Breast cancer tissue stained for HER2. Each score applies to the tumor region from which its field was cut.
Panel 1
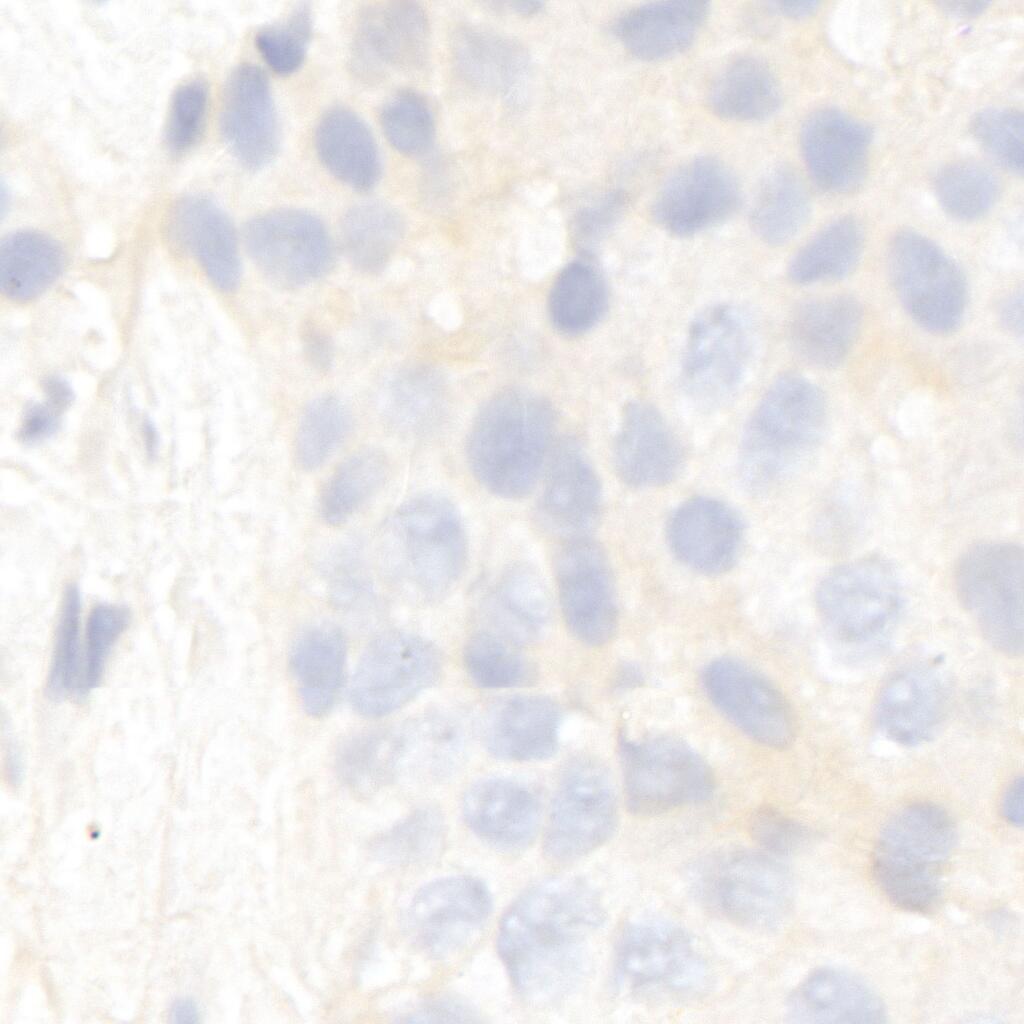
Region's HER2 IHC score: 0 (negative). A patient's HER2 score is read over the whole tumor, not one field.
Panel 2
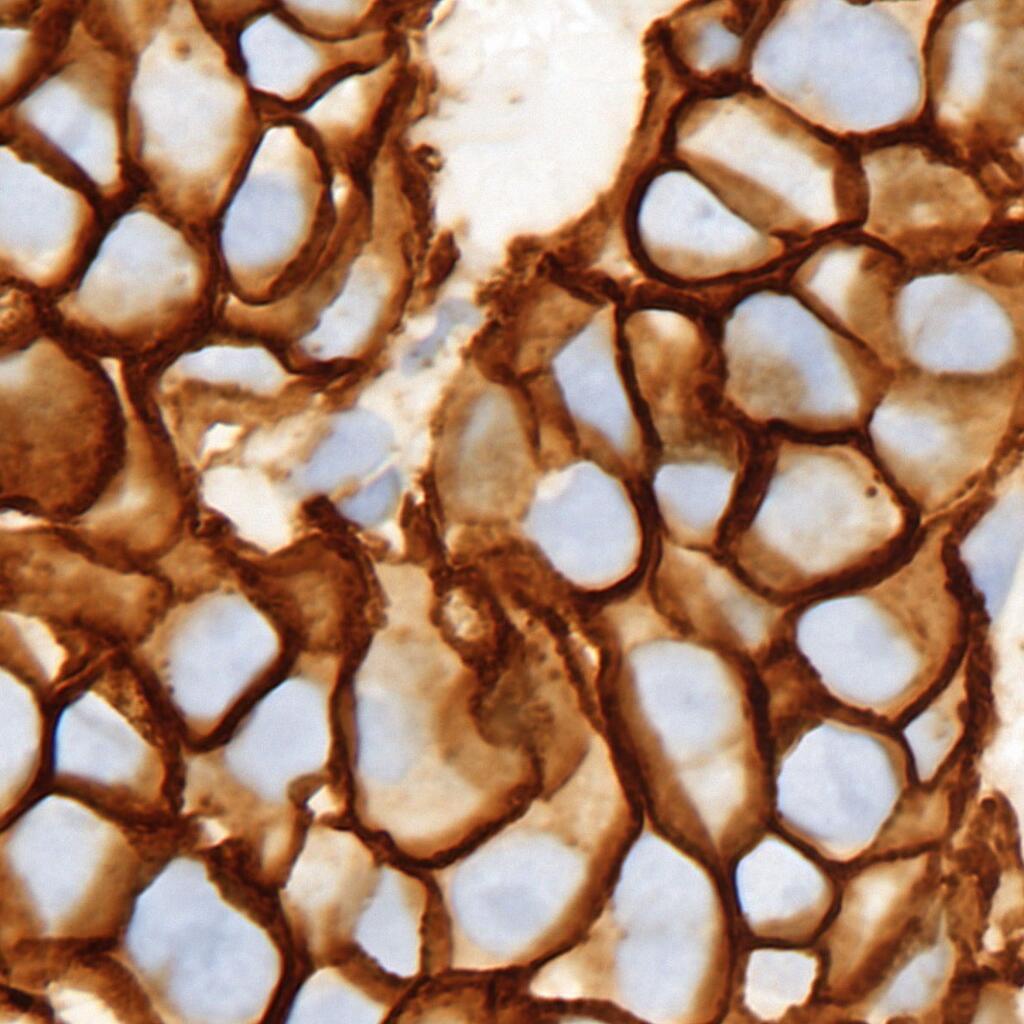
HER2 score of the region: 3+, positive.